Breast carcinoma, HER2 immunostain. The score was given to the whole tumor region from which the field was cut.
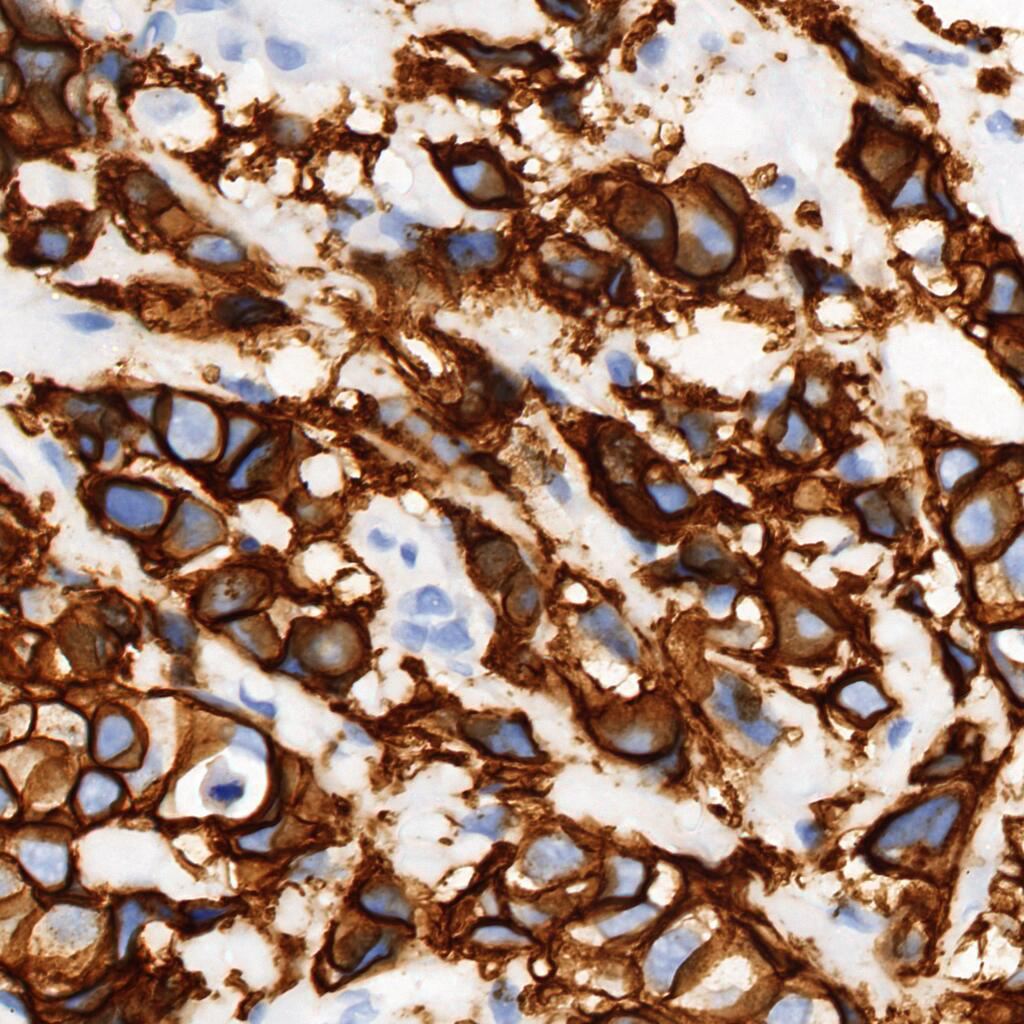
The region scores 3+, which is positive.